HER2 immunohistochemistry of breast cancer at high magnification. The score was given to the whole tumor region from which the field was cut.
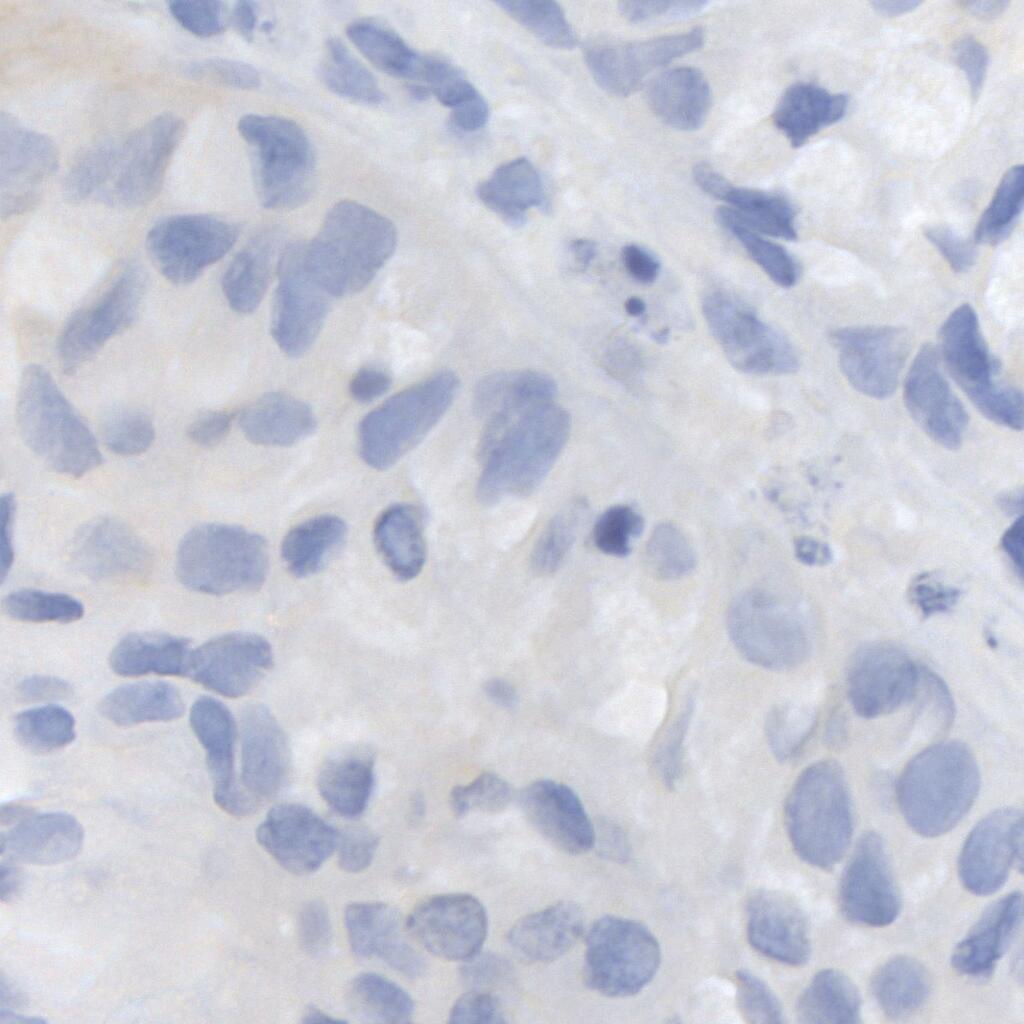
HER2 score of the region: 0
Interpretation: negative